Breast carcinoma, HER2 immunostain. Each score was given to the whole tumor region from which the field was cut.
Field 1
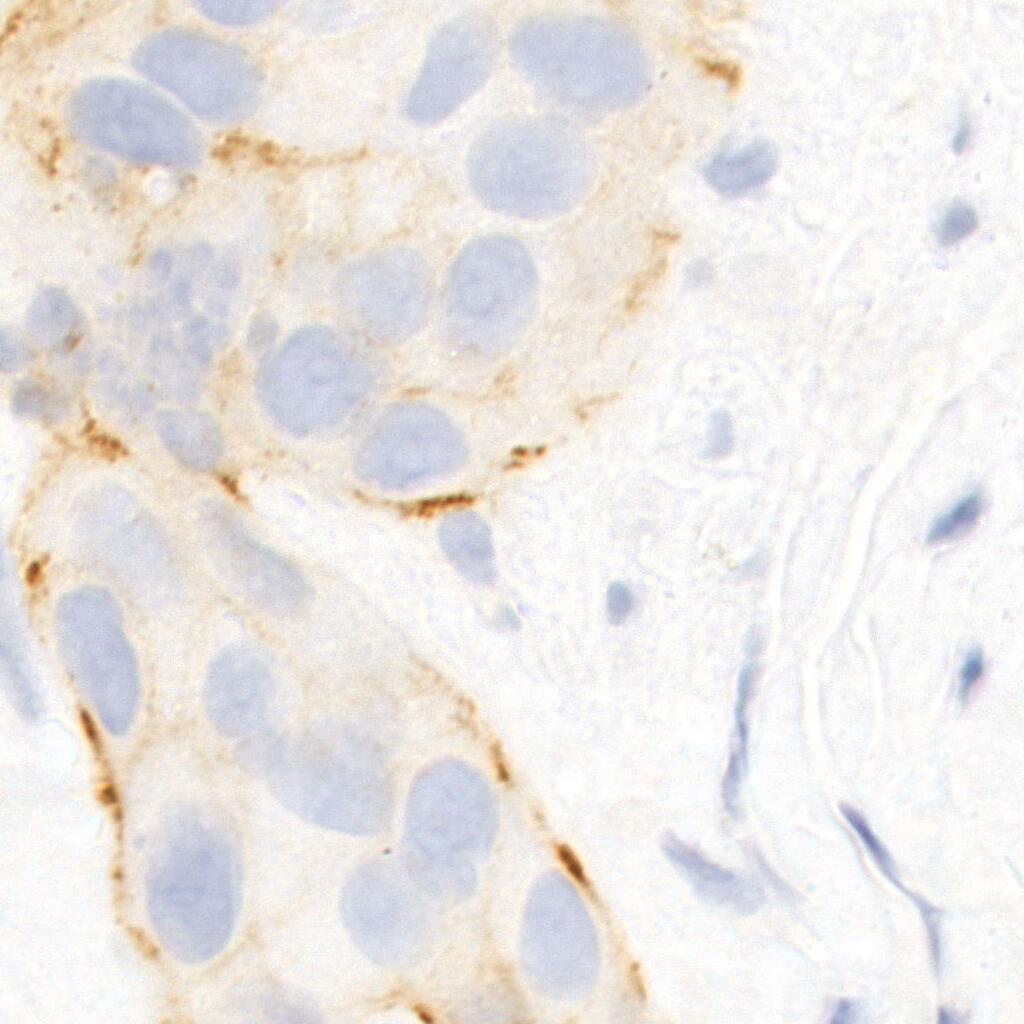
The region scores 1+, a score defined as faint or weak, incomplete membrane staining. The result is negative.
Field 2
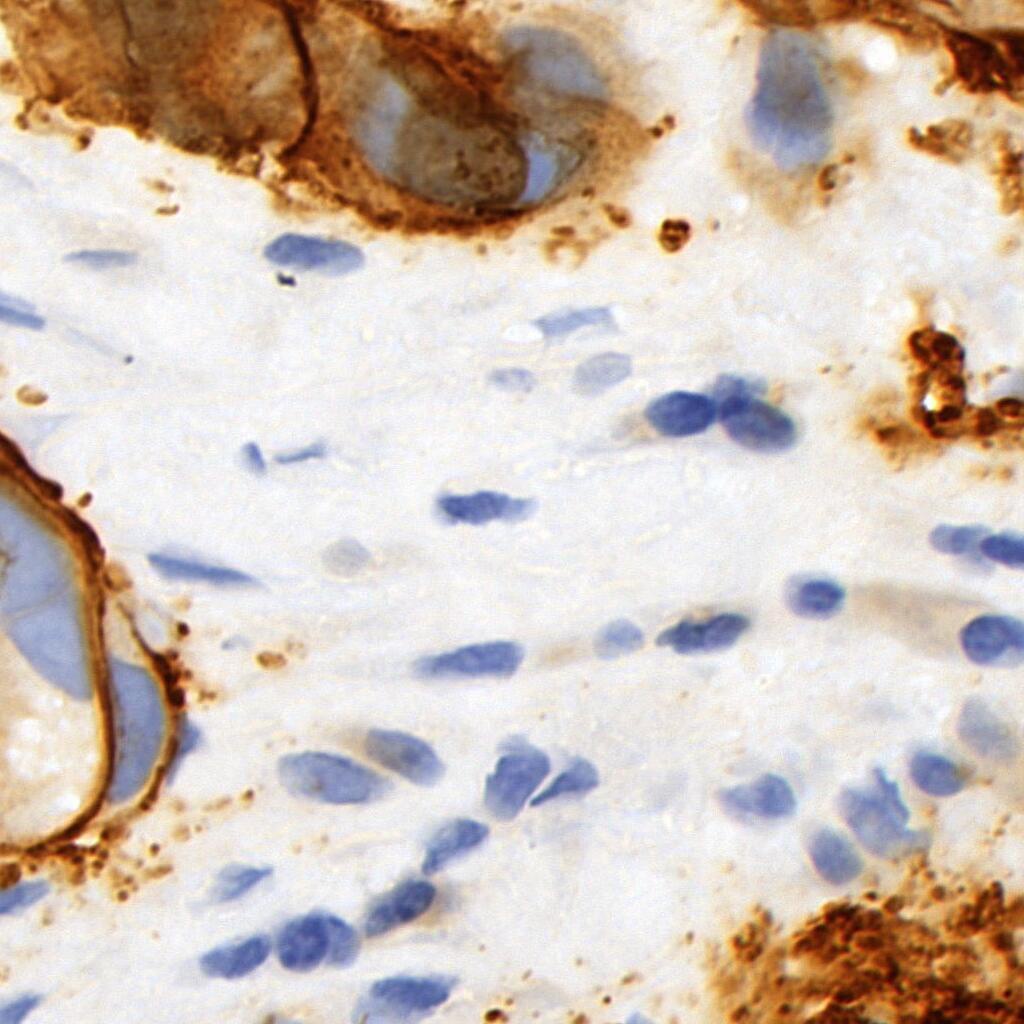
HER2 score of the region: 3+, positive.
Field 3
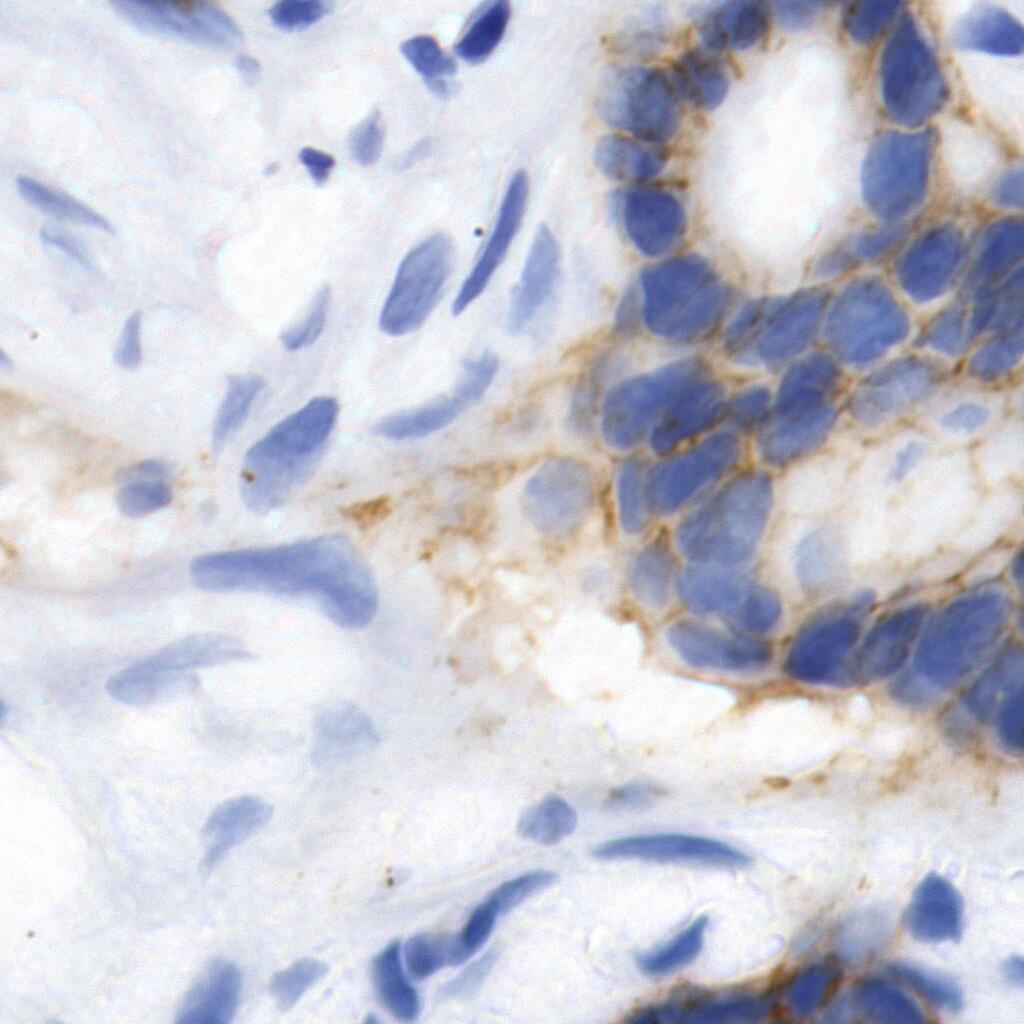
Region's HER2 IHC score: 1+, negative. This score means faint or weak, incomplete membrane staining.
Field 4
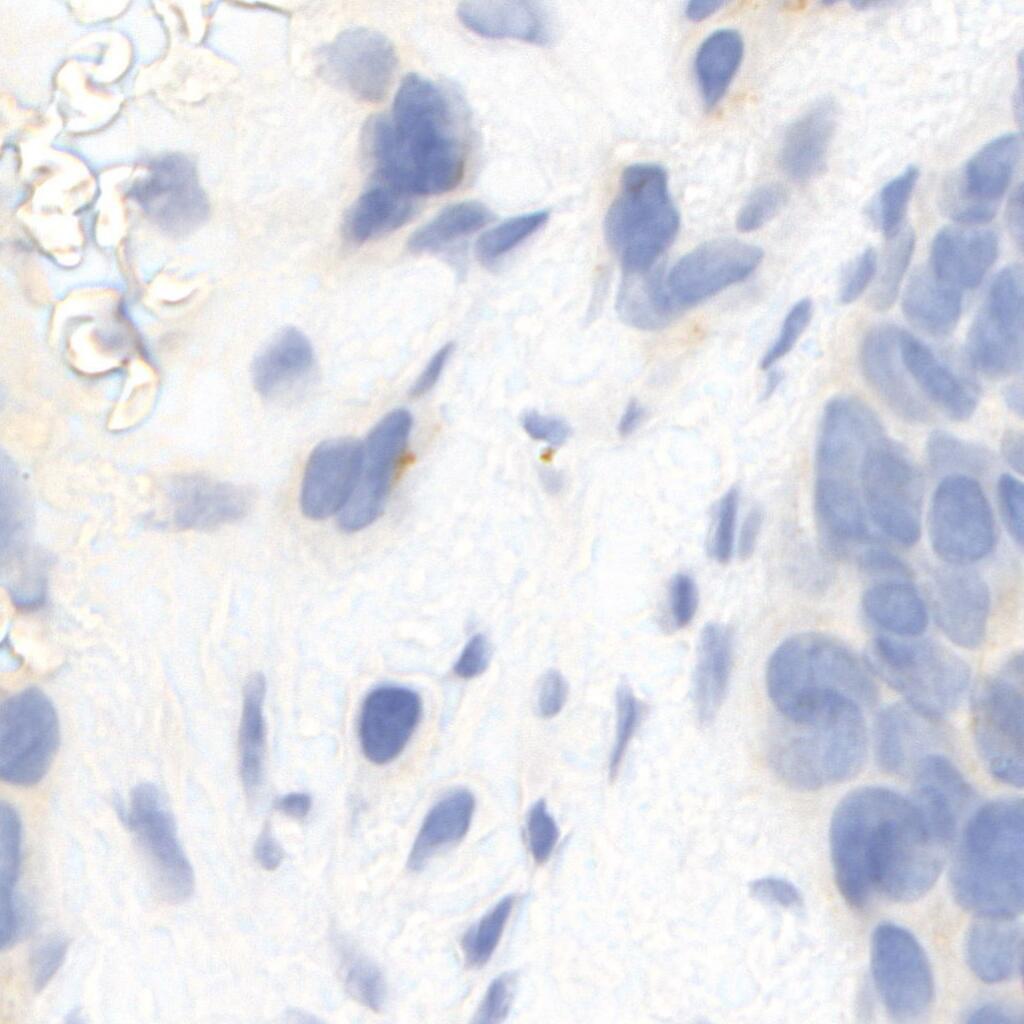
The region scores 0, which is negative.